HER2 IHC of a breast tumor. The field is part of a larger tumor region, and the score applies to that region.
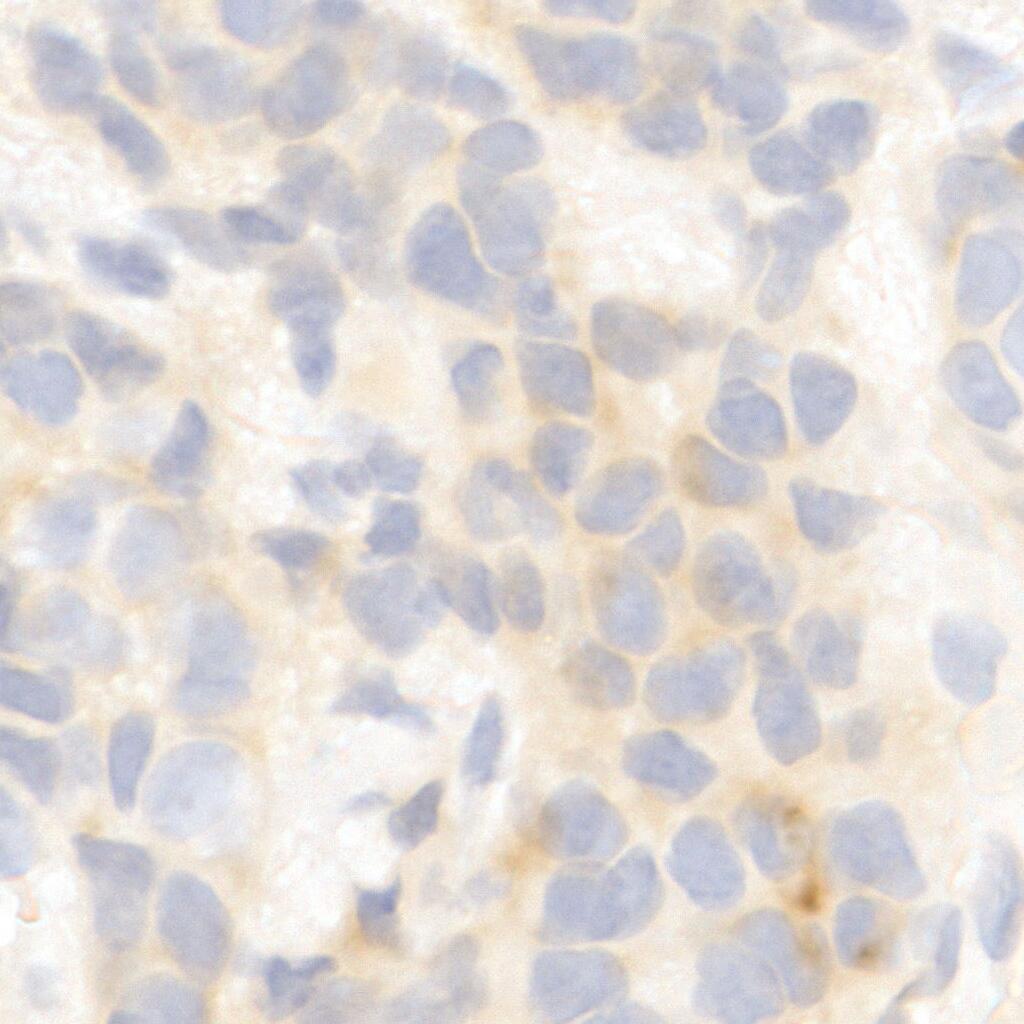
IHC score of the tumor region: 0
Interpretation: negative